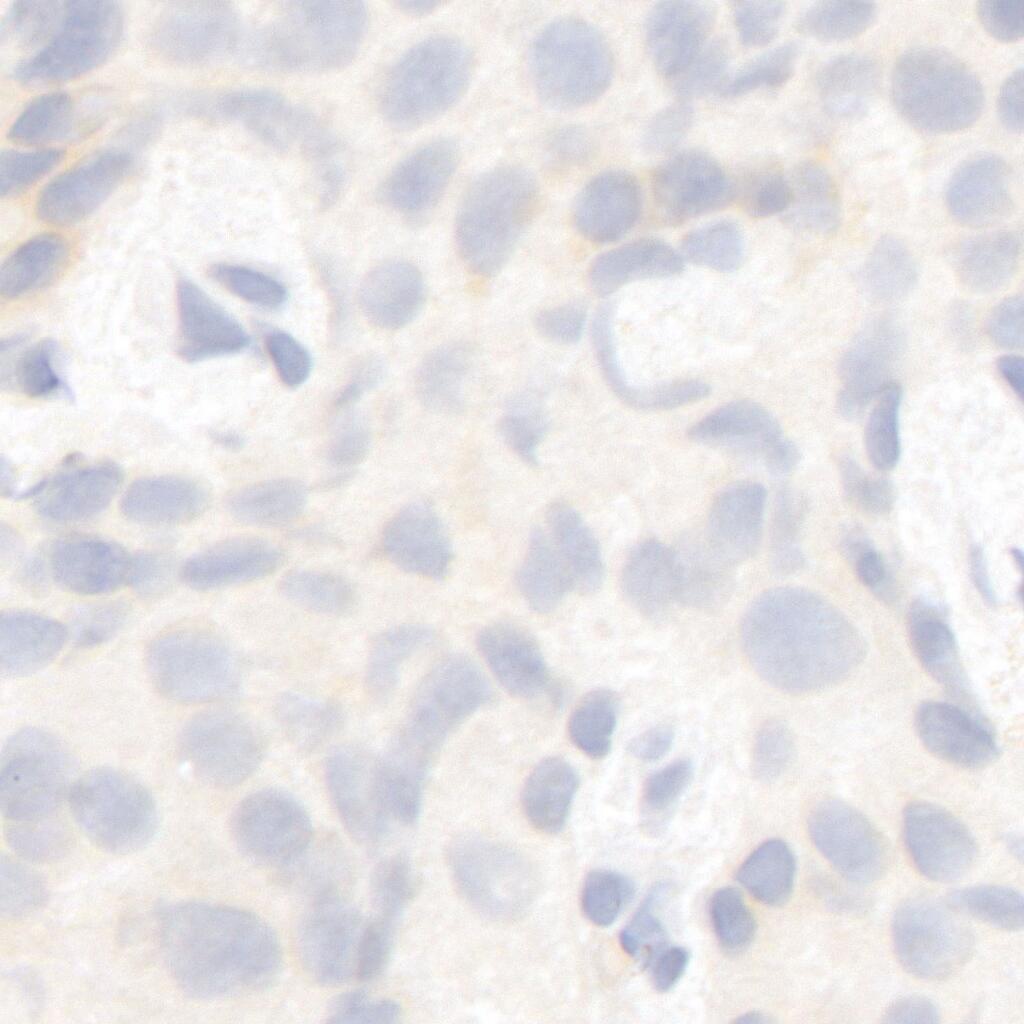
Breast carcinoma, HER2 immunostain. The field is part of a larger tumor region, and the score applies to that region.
The region scores 0, which is negative. A patient's HER2 score is read over the whole tumor, not one field.